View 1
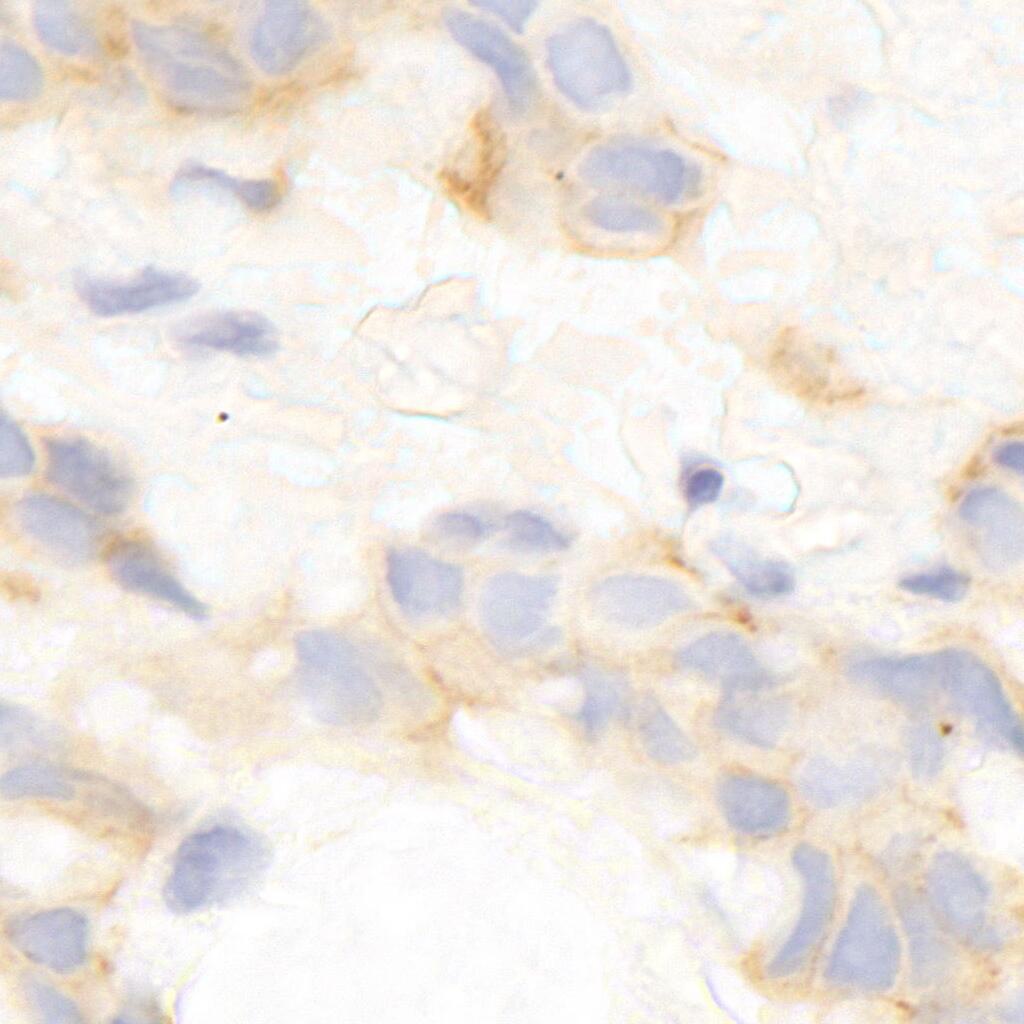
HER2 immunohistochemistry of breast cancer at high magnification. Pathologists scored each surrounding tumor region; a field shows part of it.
The region is negative for HER2 by immunohistochemistry (score 1+).
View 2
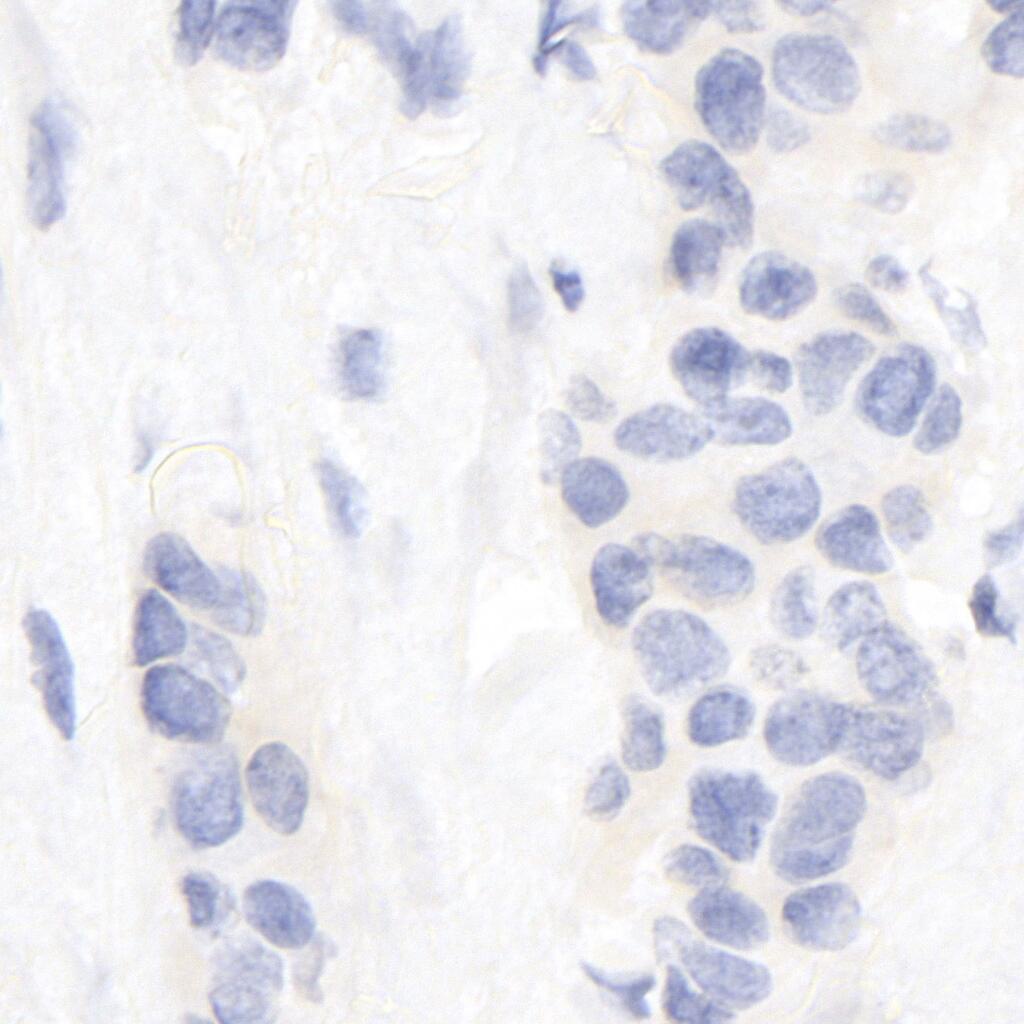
The region is negative for HER2 by immunohistochemistry (score 0).
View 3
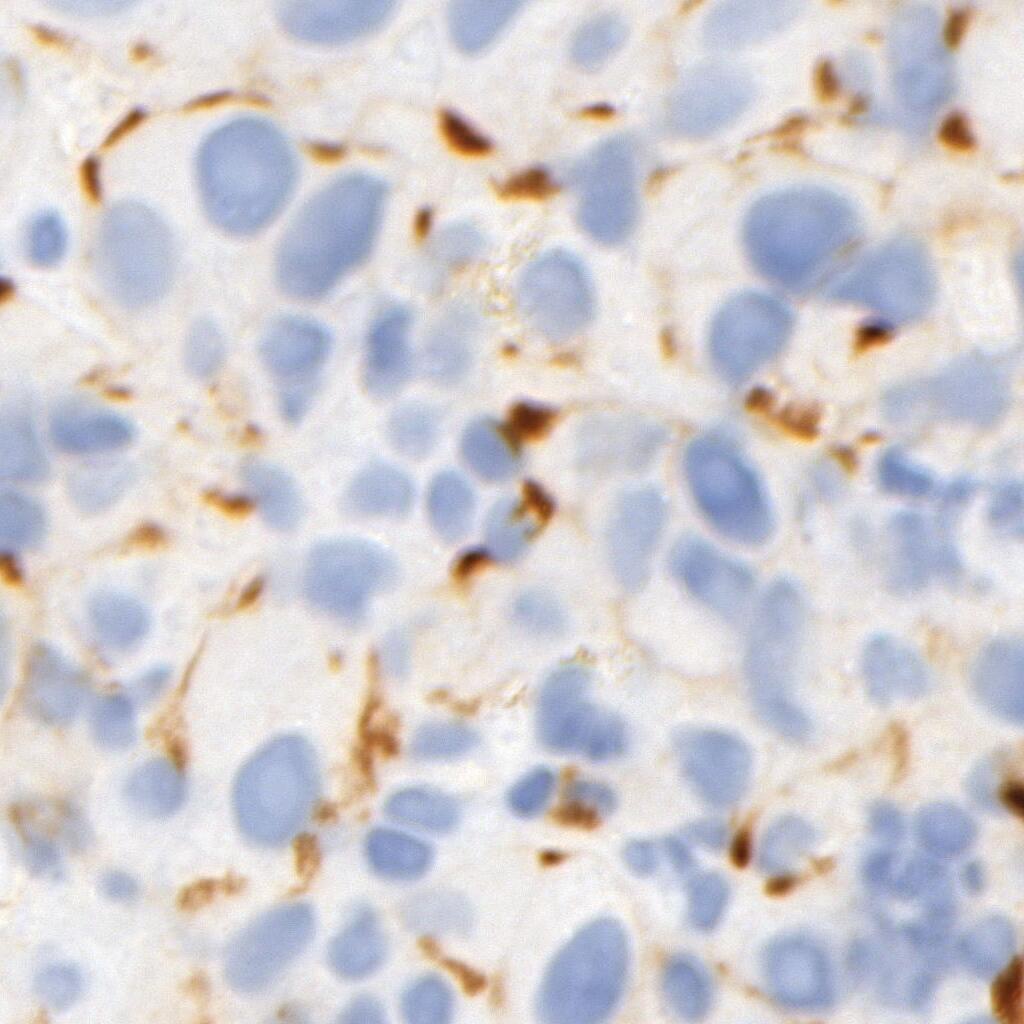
IHC score of the tumor region: 1+ (negative).